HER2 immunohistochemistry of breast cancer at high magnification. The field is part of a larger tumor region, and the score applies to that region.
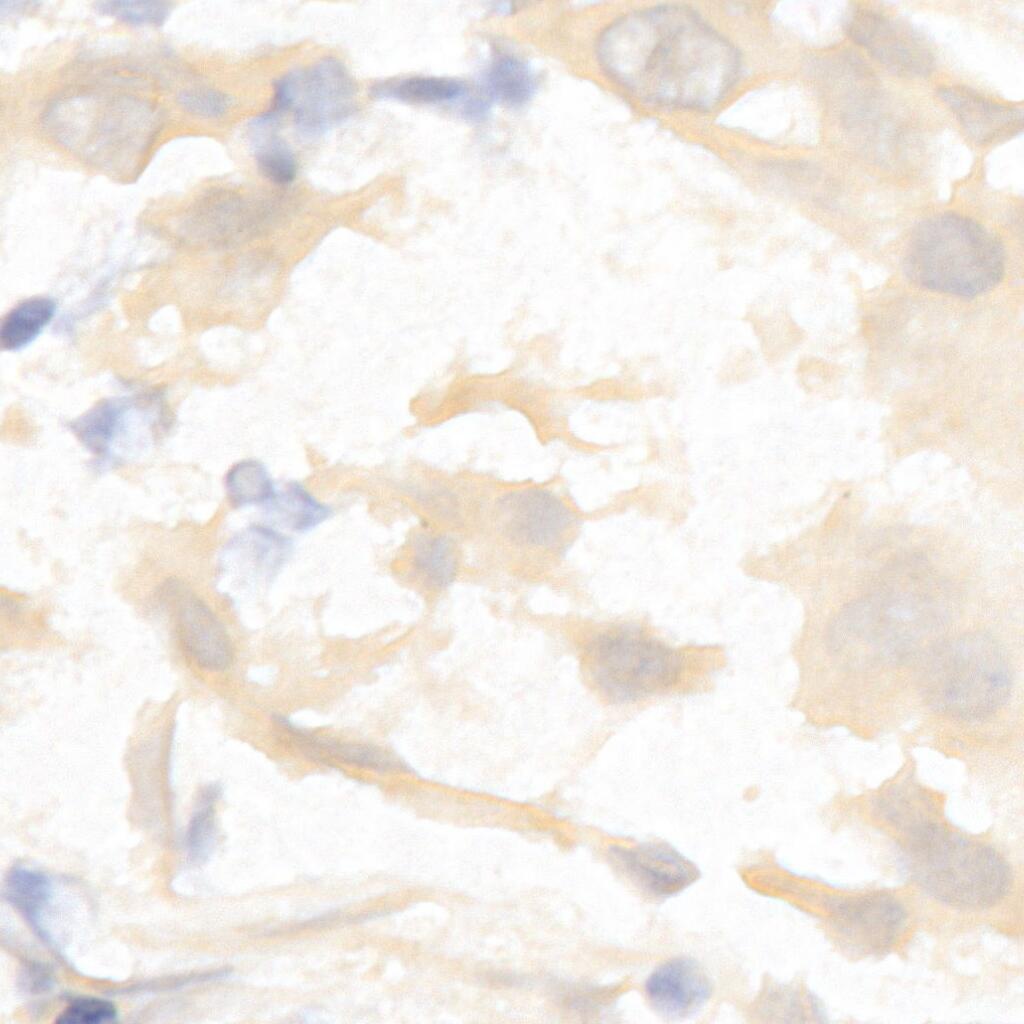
Region's HER2 IHC score: 0
Interpretation: negative